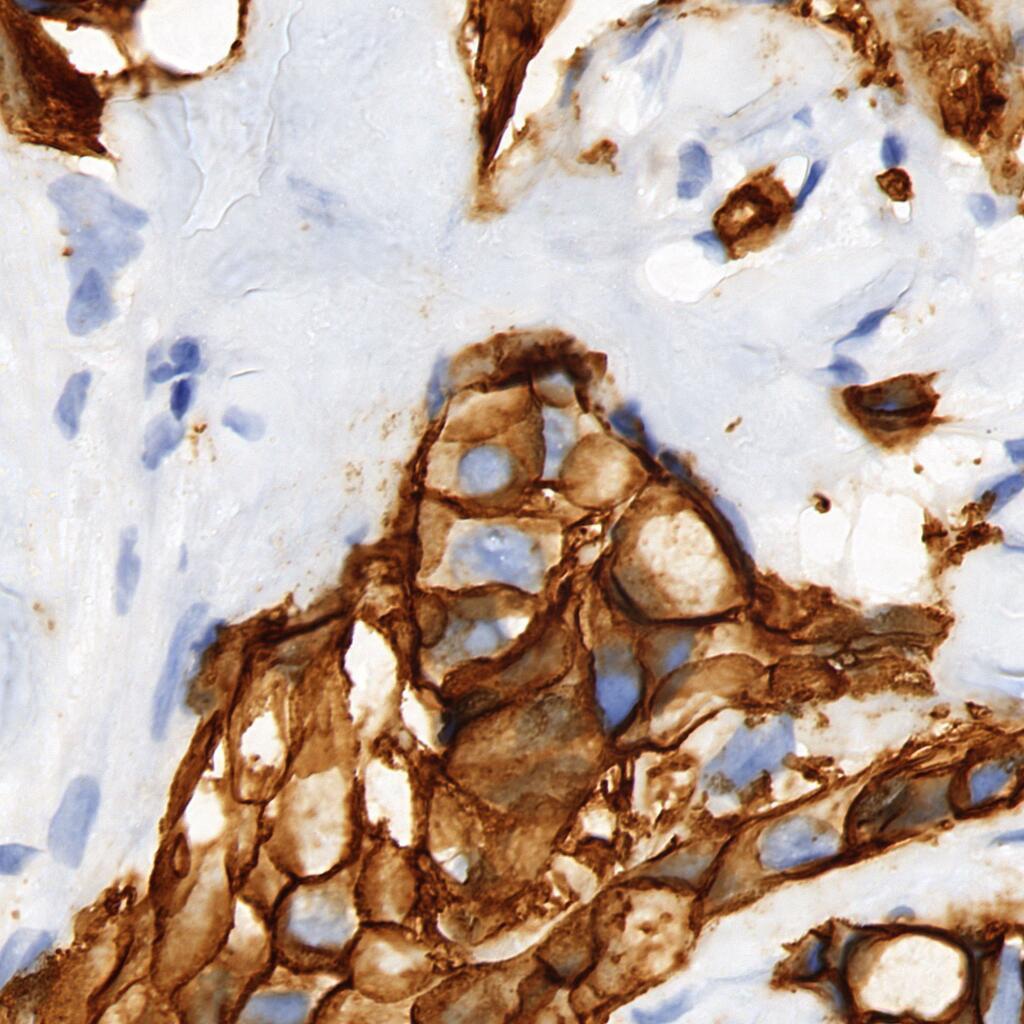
Breast carcinoma, HER2 immunostain.
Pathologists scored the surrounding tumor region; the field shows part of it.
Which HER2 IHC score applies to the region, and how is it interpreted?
The region scores 3+, which is positive.